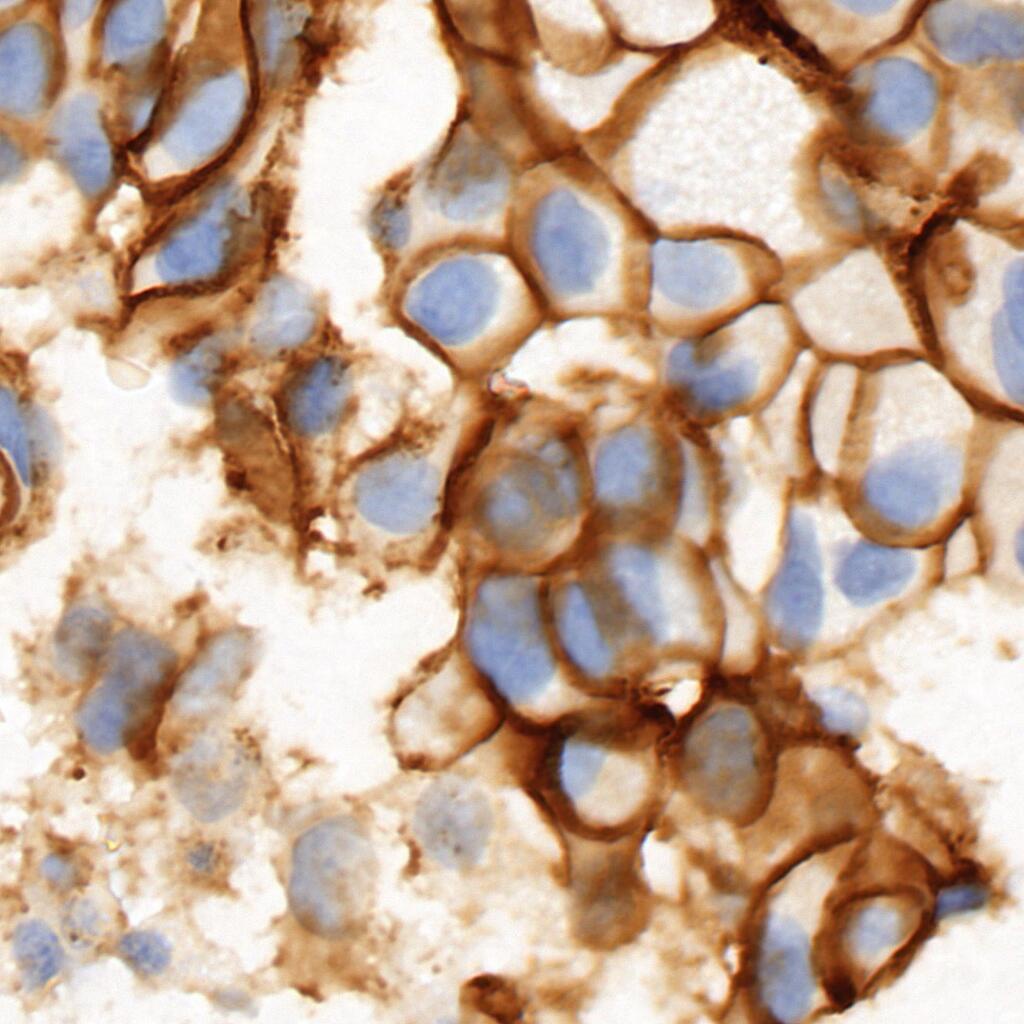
Immunostain for HER2 (ERBB2) on breast carcinoma, high-power view.
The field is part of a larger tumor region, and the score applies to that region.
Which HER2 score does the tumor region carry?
The region scores 3+, a score defined as intense, complete circumferential membrane staining in over 10% of tumor cells. The result is positive.